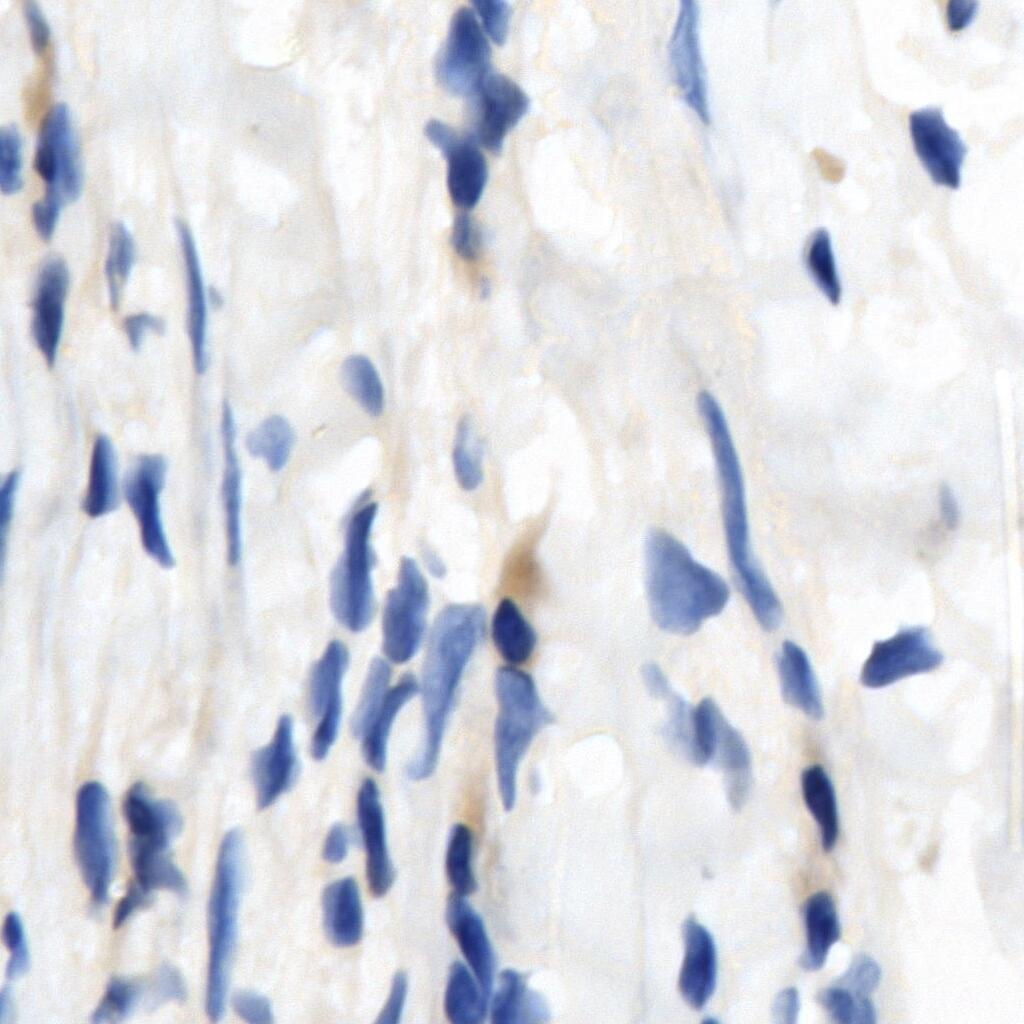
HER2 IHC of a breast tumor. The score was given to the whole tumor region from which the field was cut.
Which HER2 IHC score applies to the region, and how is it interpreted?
HER2 score of the region: 0, negative.